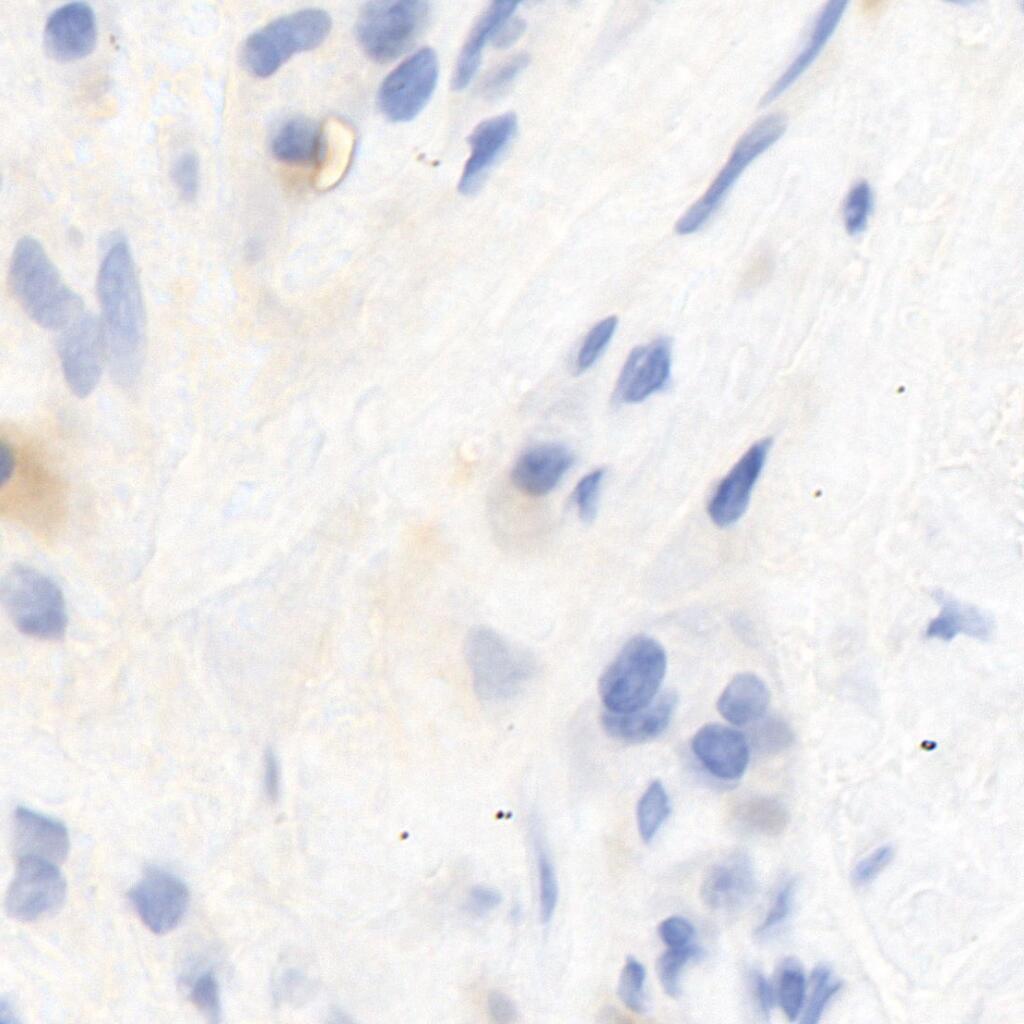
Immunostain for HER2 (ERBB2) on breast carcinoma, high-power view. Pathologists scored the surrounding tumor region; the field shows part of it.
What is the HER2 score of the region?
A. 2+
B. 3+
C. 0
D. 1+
C. 0